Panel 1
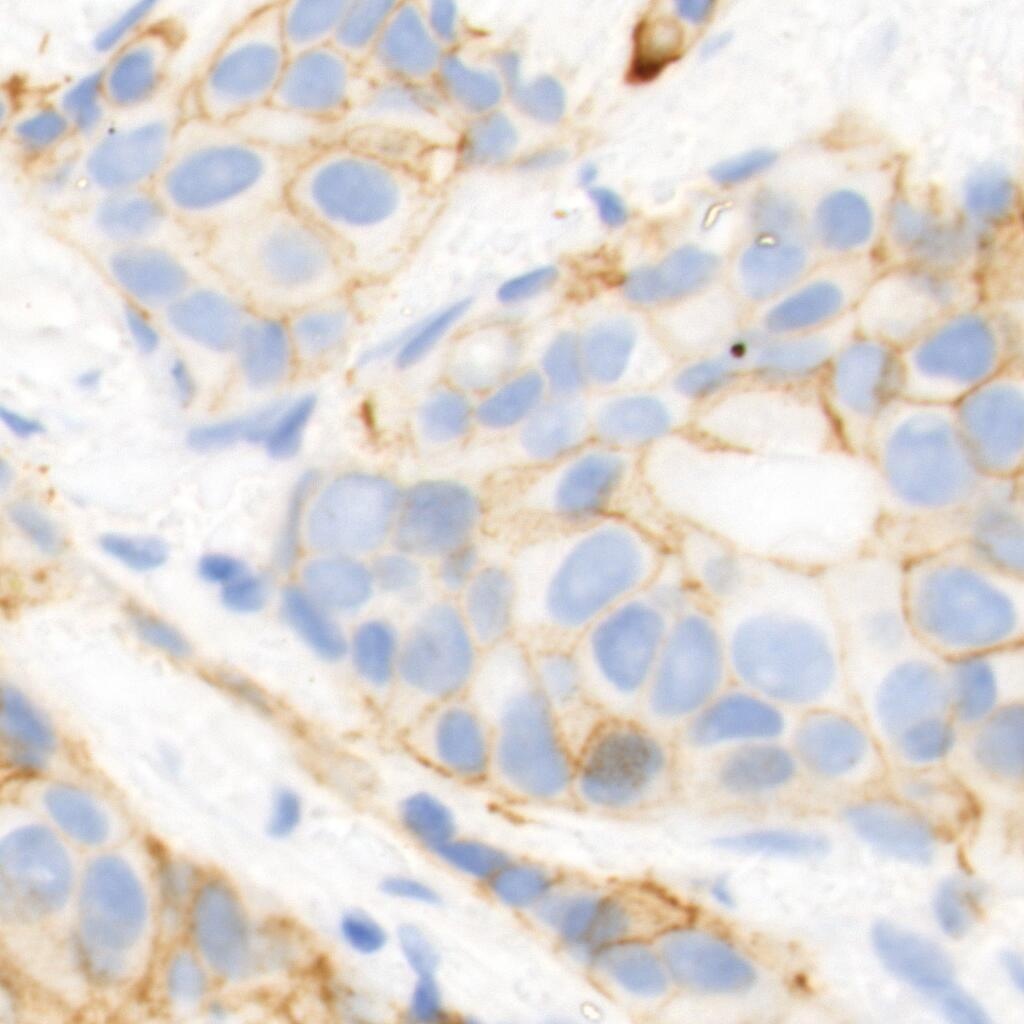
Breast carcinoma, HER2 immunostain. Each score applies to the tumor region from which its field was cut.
HER2 score of the region: 2+
Interpretation: equivocal
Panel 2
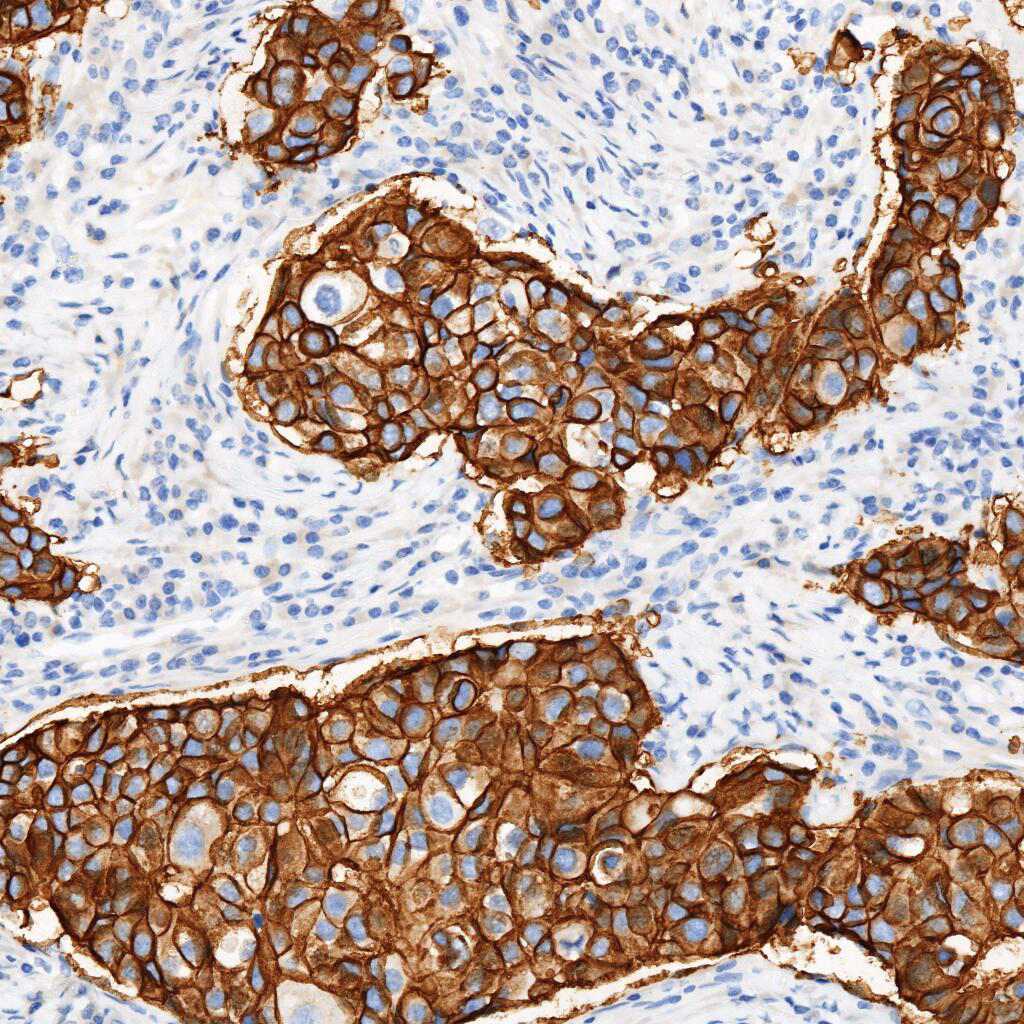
HER2 score of the region: 3+
Interpretation: positive
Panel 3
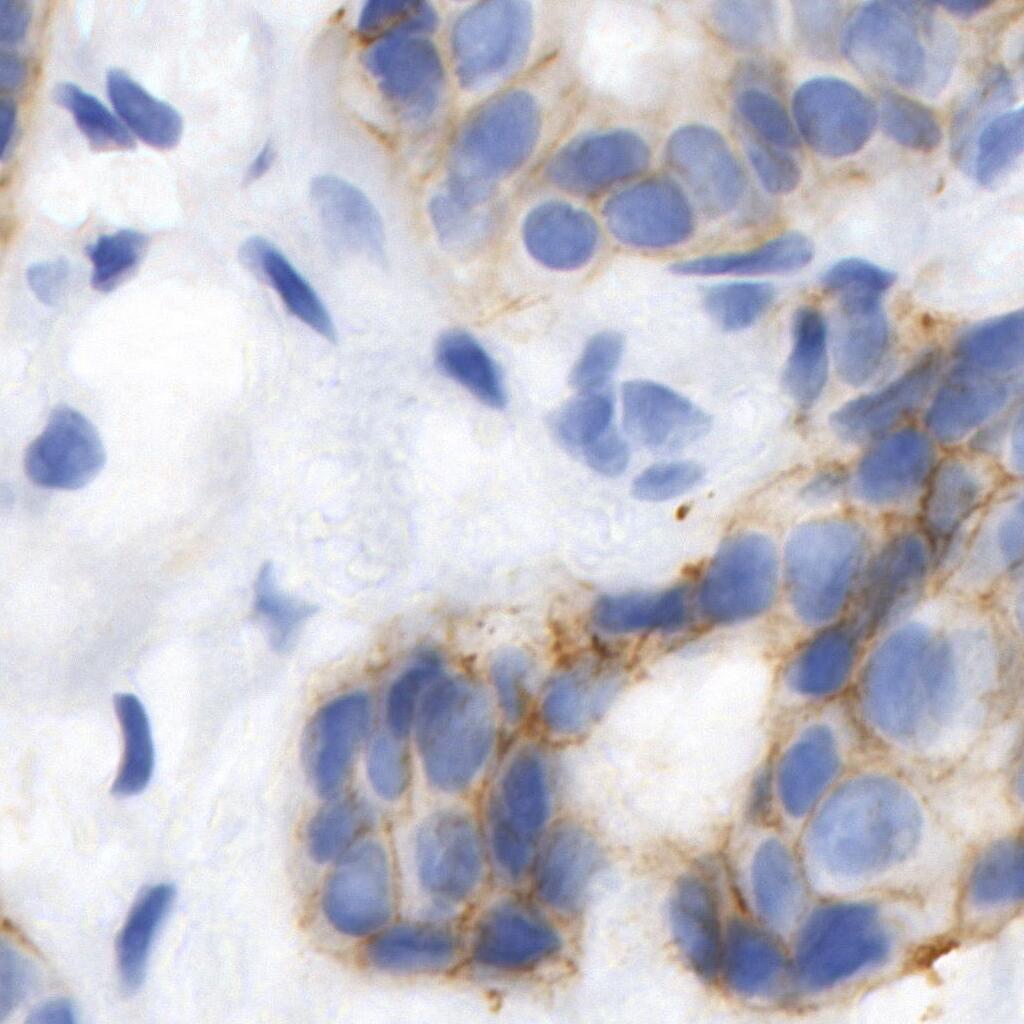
IHC score of the tumor region: 1+
Interpretation: negative